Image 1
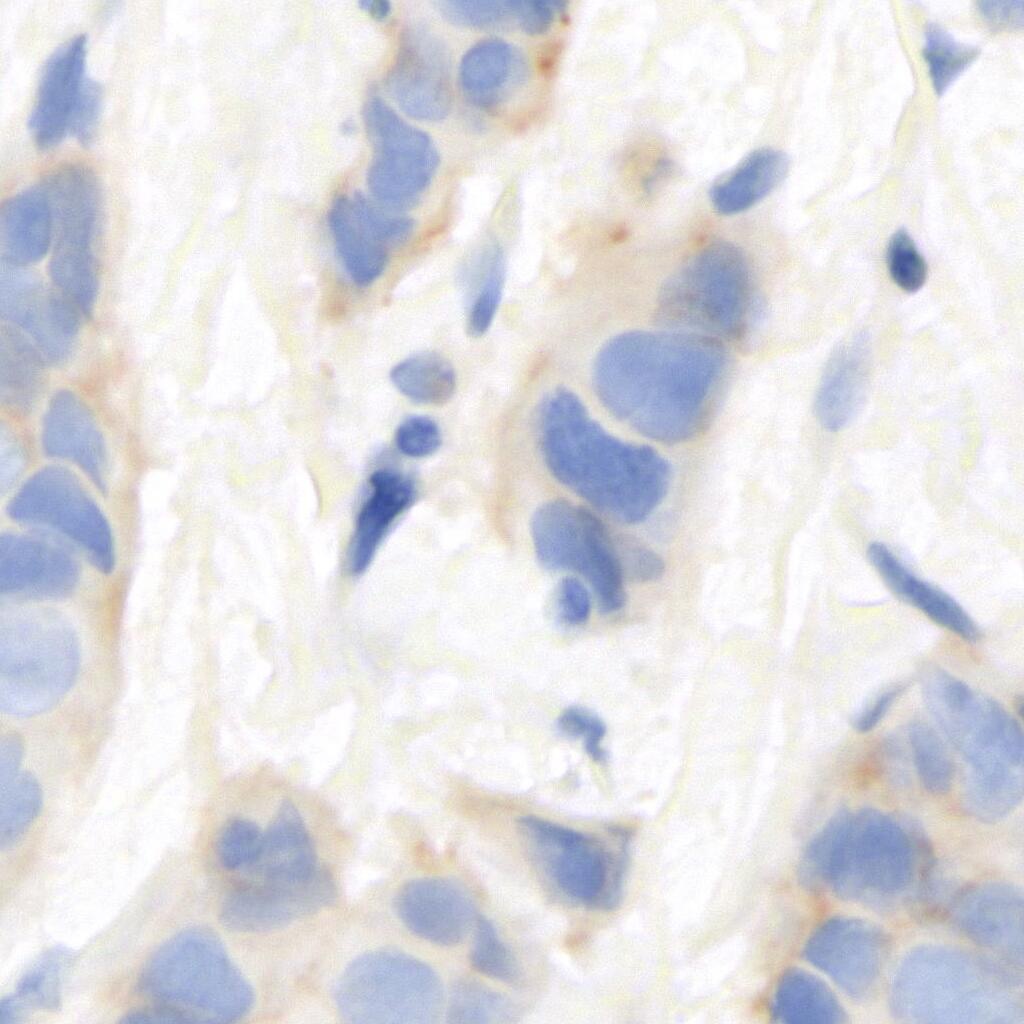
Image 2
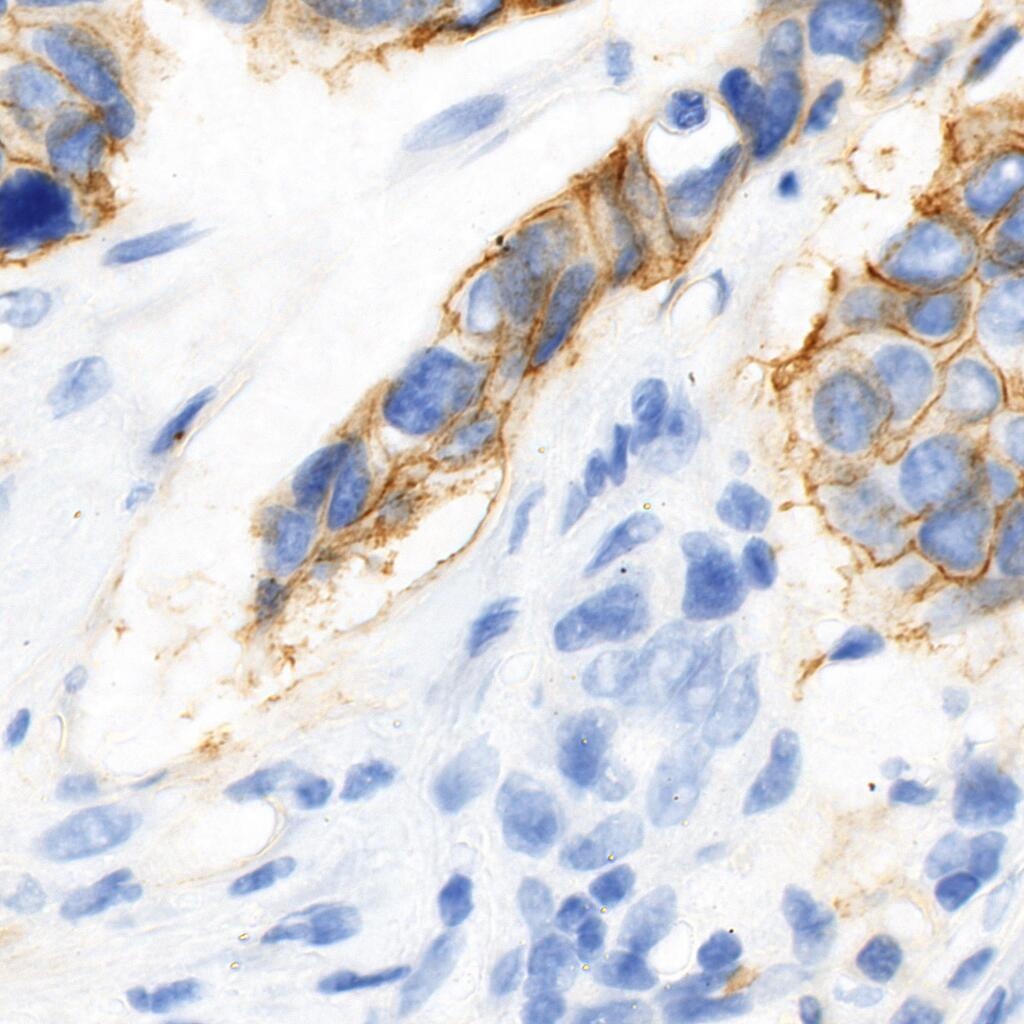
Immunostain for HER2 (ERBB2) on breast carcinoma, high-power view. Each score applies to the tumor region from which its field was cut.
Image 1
HER2 score of the region: 1+
Interpretation: negative
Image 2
HER2 score of the region: 2+
Interpretation: equivocal